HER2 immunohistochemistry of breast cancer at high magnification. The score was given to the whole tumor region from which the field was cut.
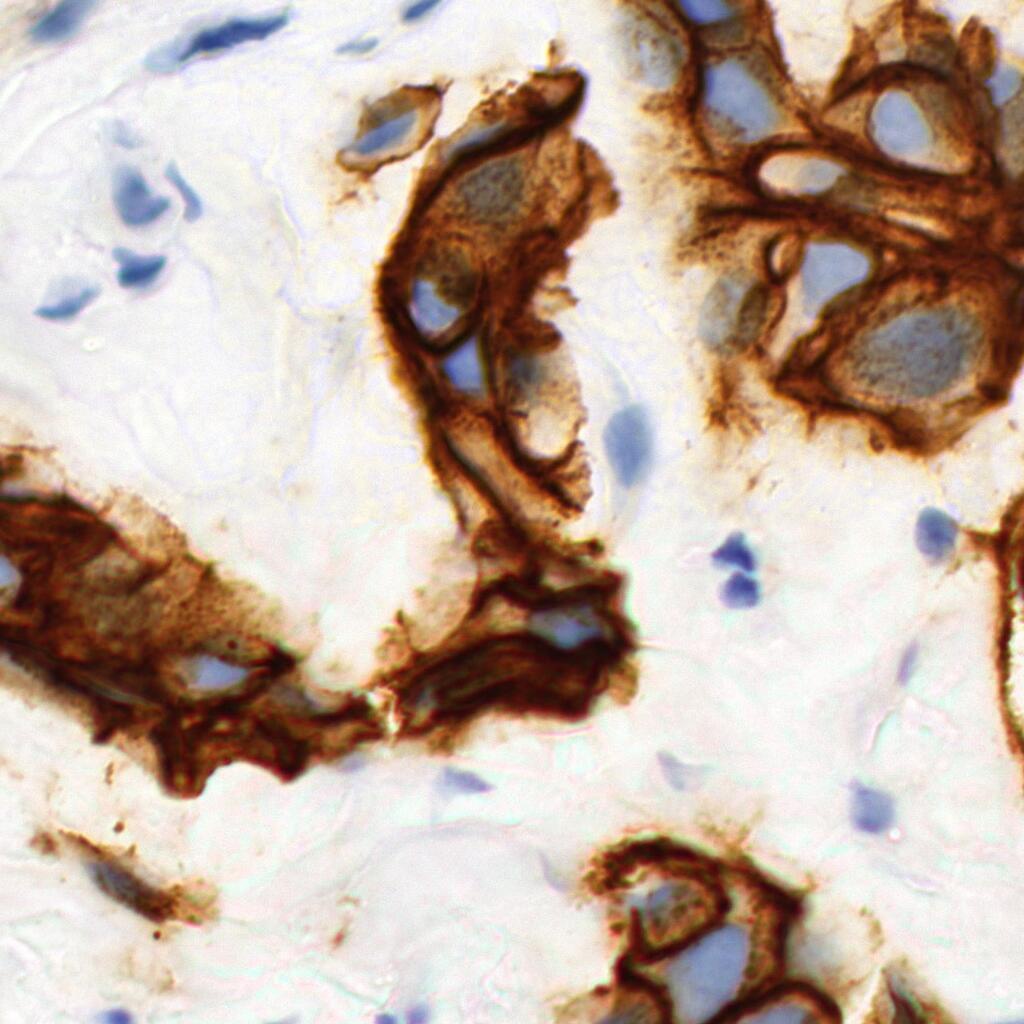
Region's HER2 IHC score: 3+
Interpretation: positive